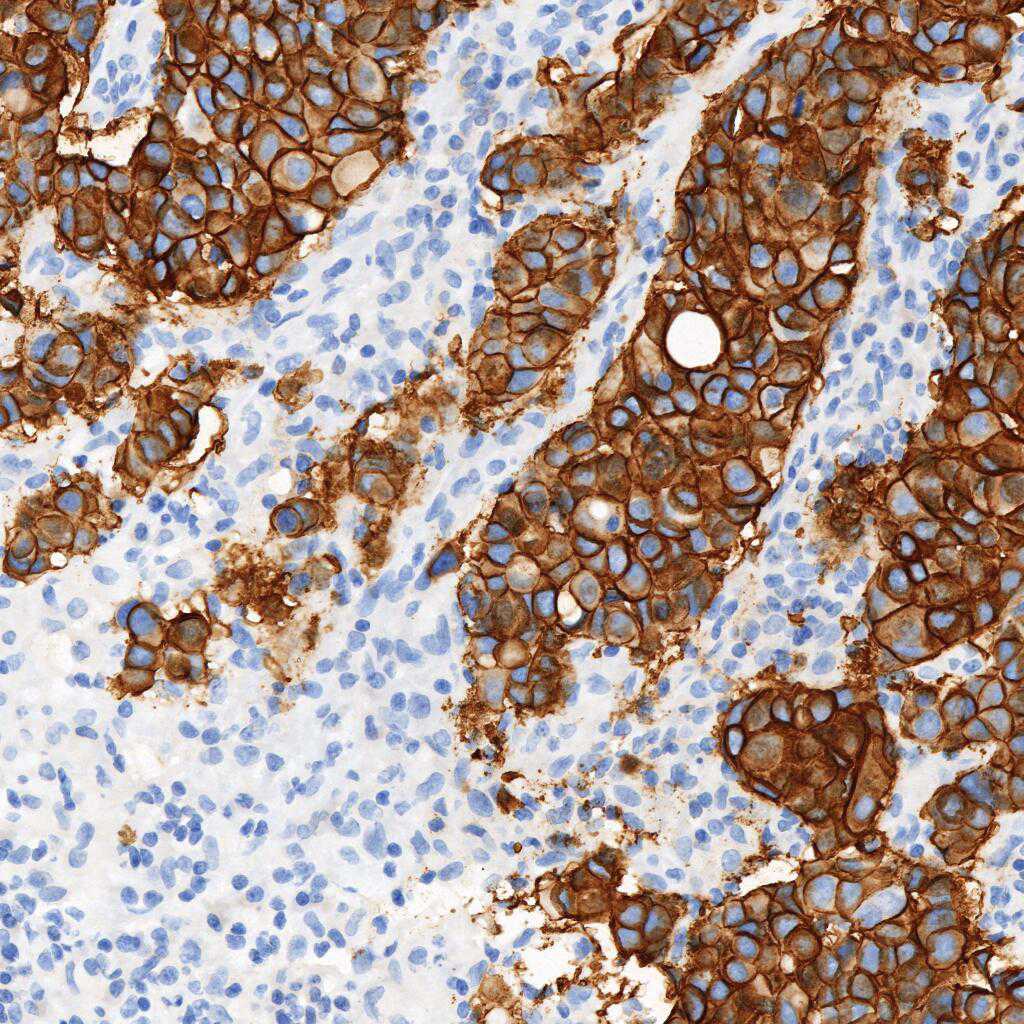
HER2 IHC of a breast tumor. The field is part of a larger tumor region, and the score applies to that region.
HER2 score of the region: 3+
Interpretation: positive